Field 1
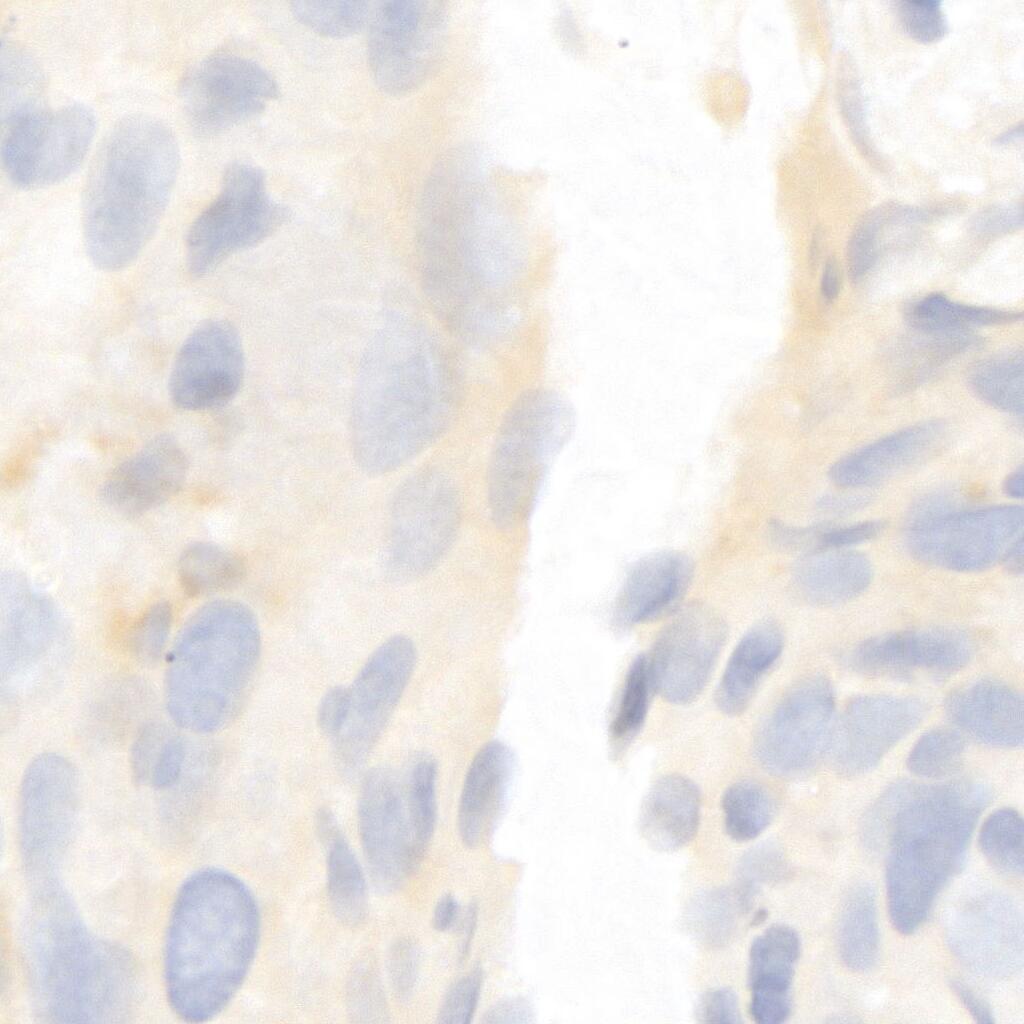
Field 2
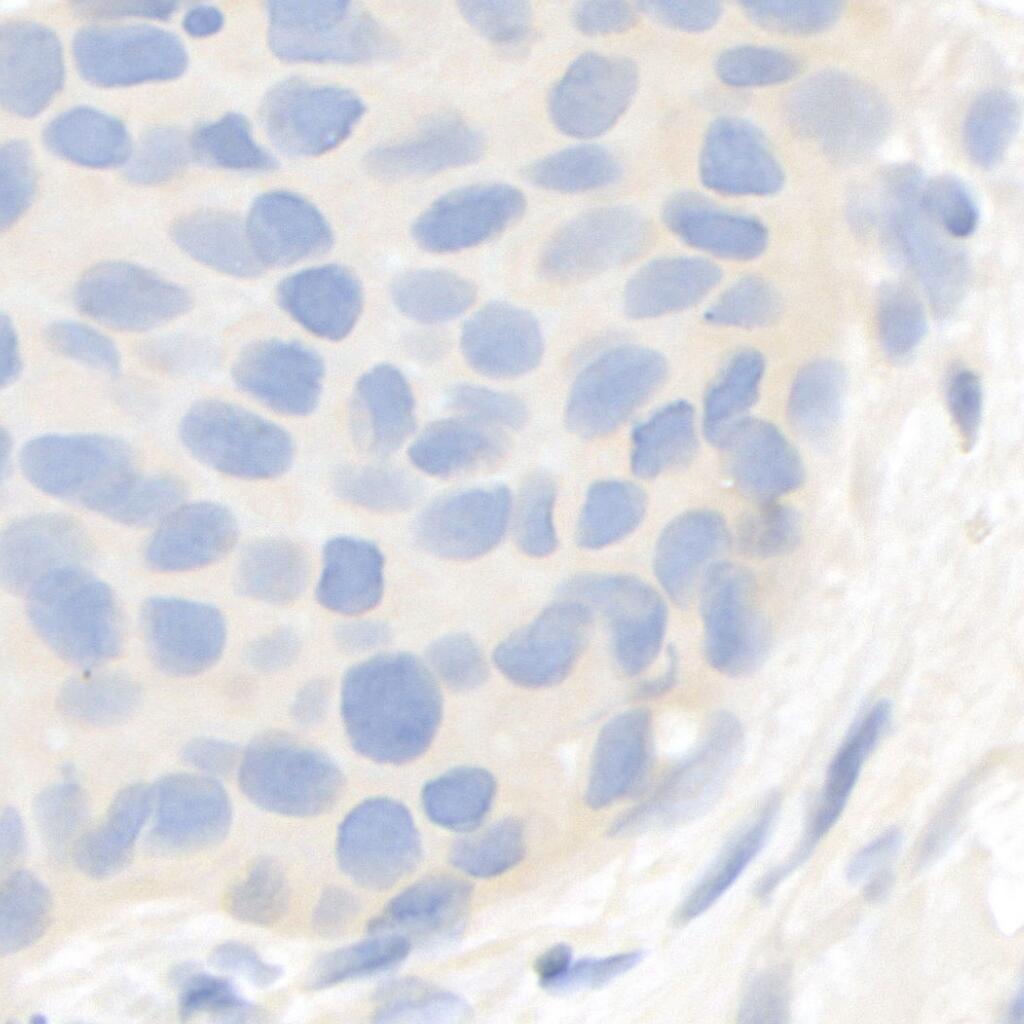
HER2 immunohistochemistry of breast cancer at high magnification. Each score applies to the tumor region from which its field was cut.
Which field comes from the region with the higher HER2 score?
The region of Field 1 (1+) scores higher than the region of Field 2 (0).
Field 1: negative.
Field 2: negative.